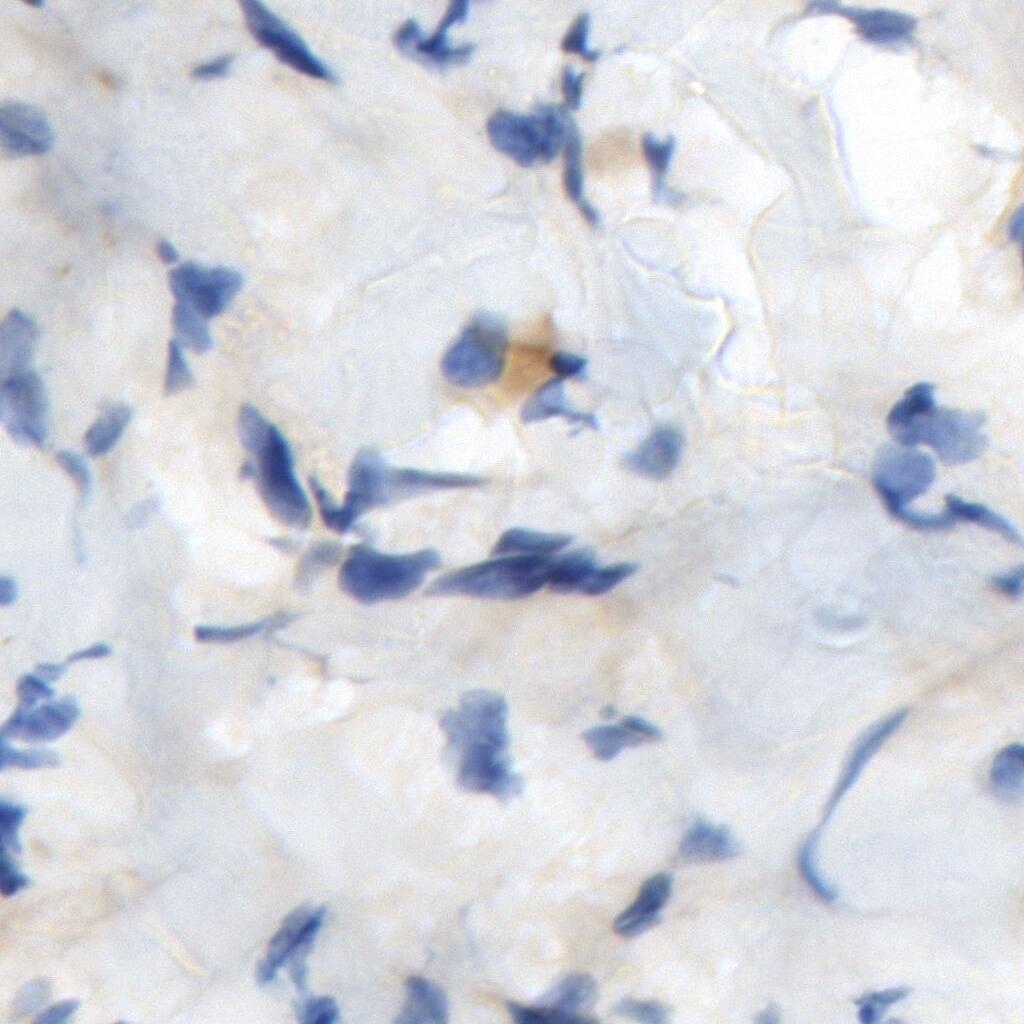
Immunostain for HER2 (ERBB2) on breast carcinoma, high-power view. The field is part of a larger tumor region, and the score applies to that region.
{"region_her2_ihc_score": "0", "interpretation": "negative"}